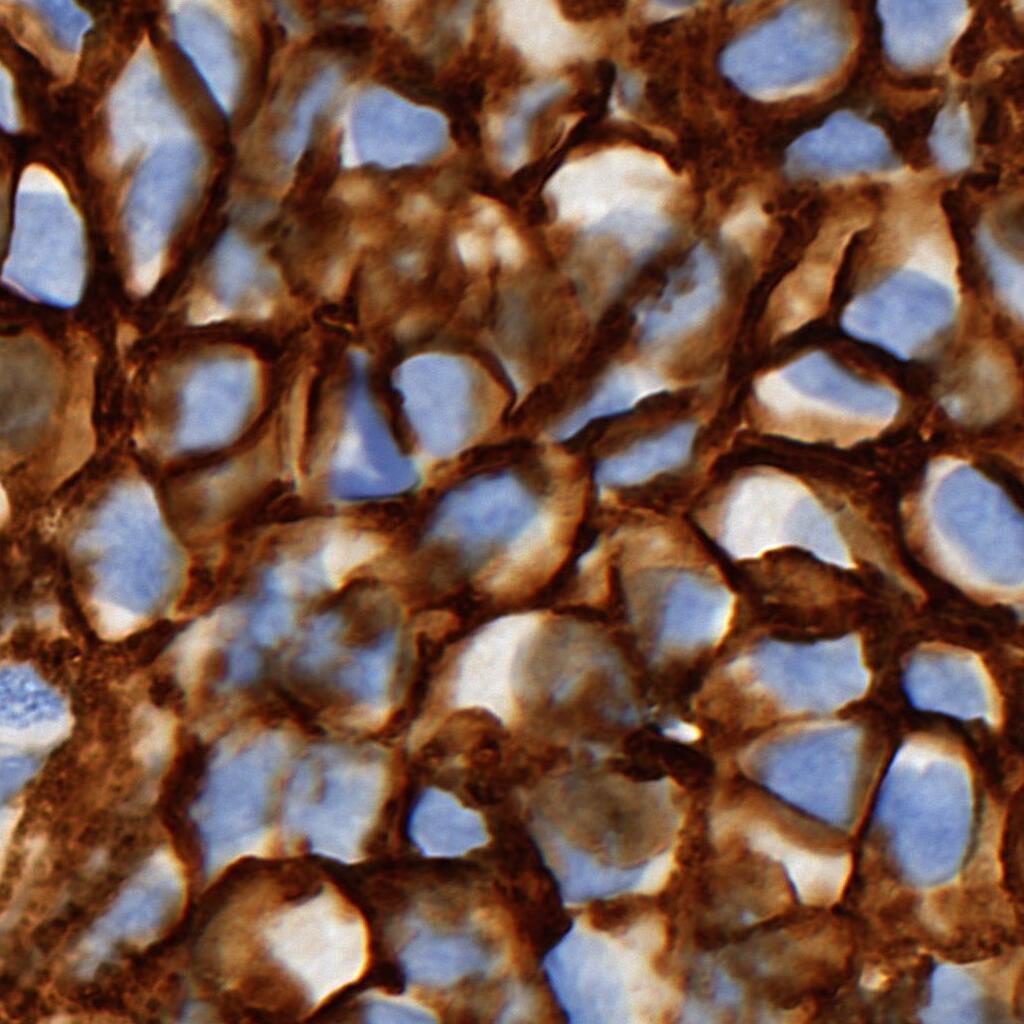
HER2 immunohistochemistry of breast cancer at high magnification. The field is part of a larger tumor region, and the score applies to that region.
IHC score of the tumor region: 3+
Interpretation: positive